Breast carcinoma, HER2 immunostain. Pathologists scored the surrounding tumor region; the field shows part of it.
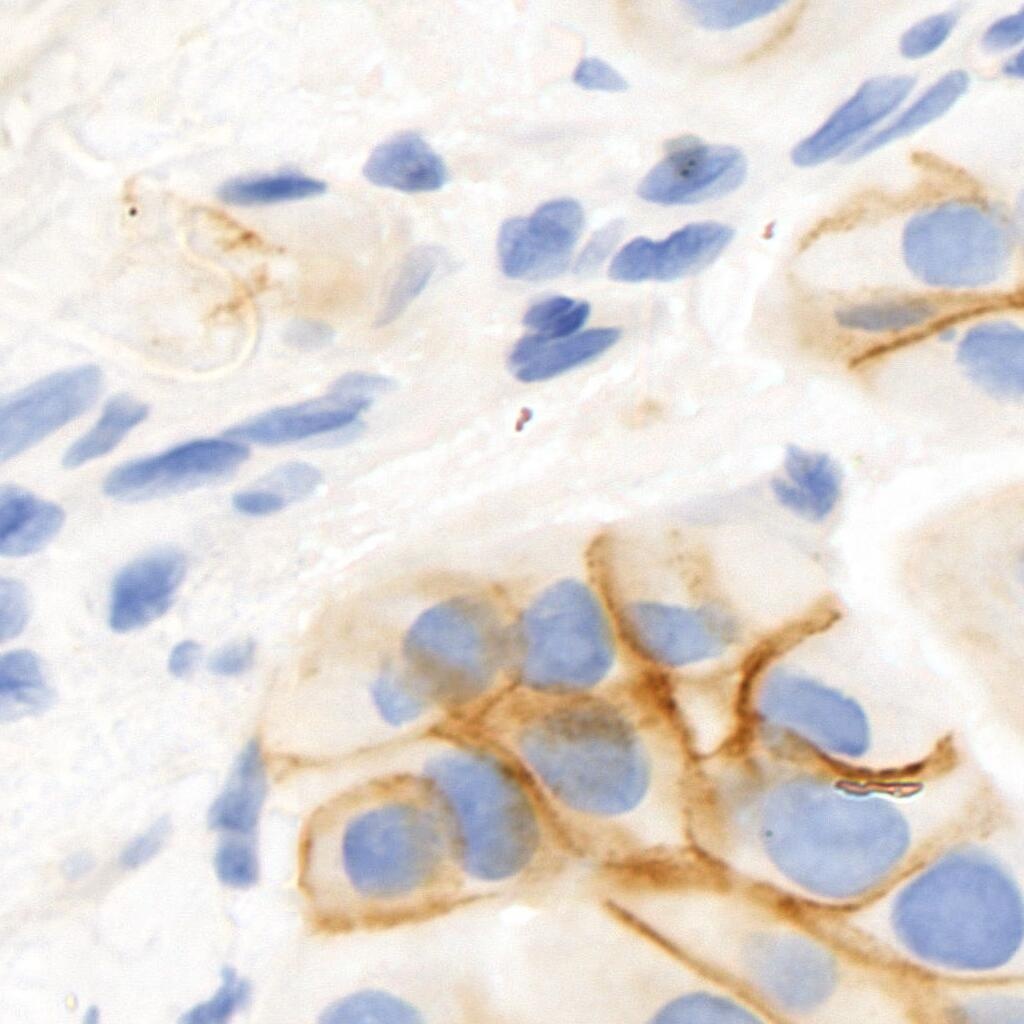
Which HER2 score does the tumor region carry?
IHC score of the tumor region: 2+, equivocal. A patient's HER2 score is read over the whole tumor, not one field.